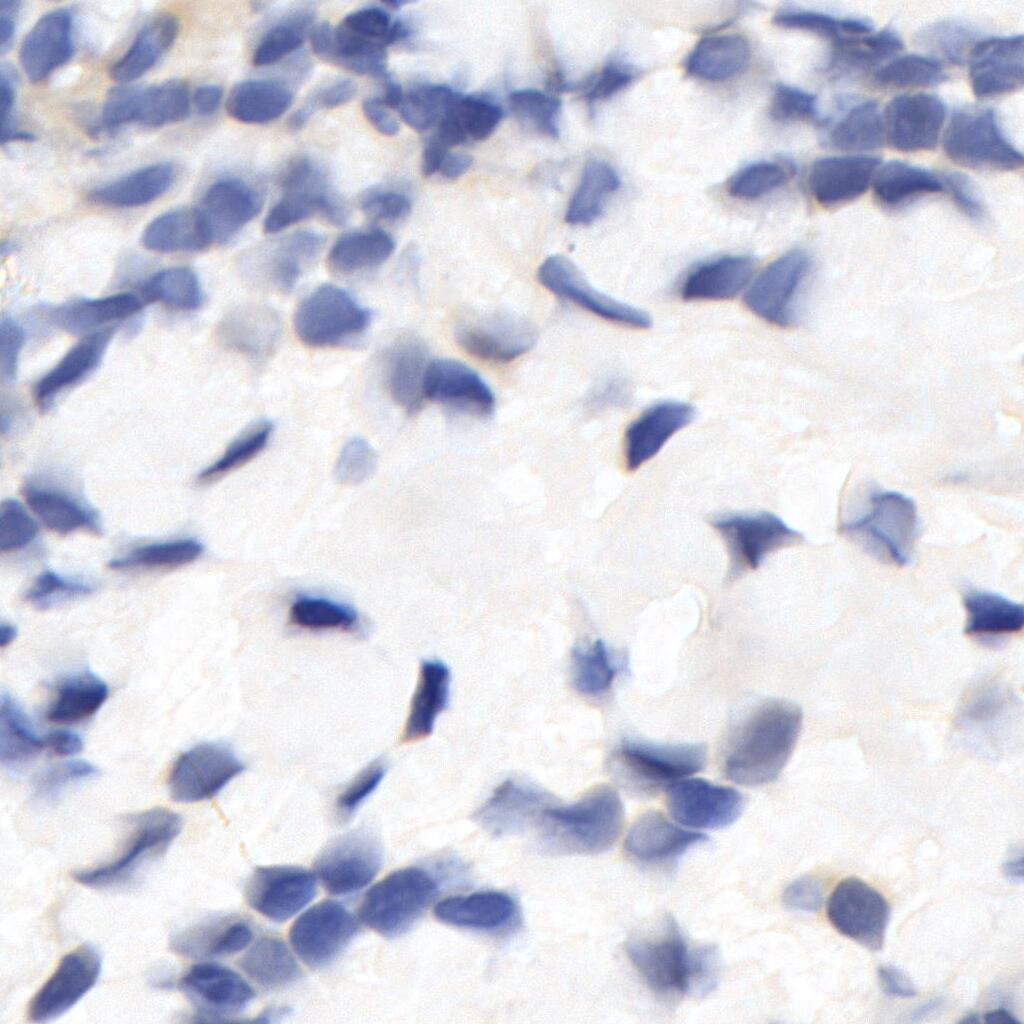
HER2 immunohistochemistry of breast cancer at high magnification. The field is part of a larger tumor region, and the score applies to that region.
HER2 score of the region: 0
Interpretation: negative